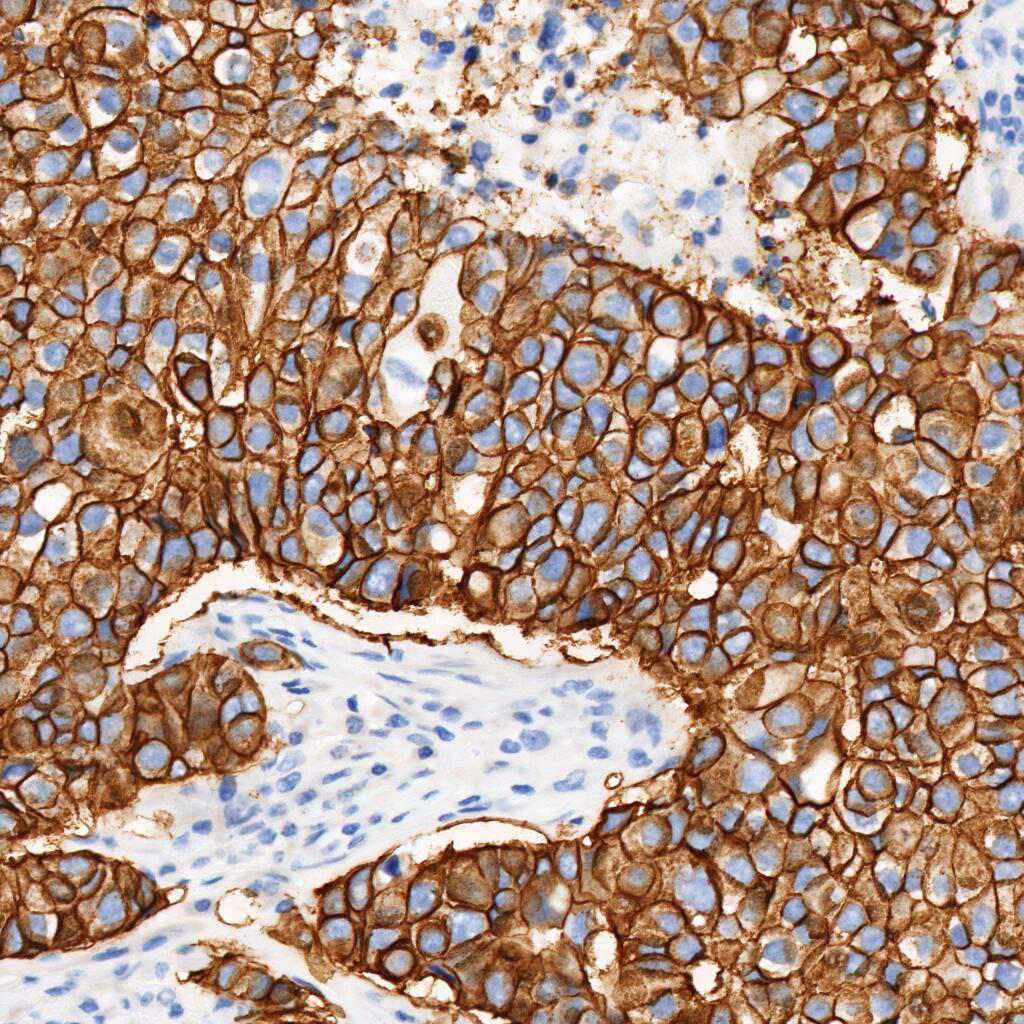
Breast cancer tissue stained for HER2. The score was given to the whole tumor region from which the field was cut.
IHC score of the tumor region: 3+
Interpretation: positive